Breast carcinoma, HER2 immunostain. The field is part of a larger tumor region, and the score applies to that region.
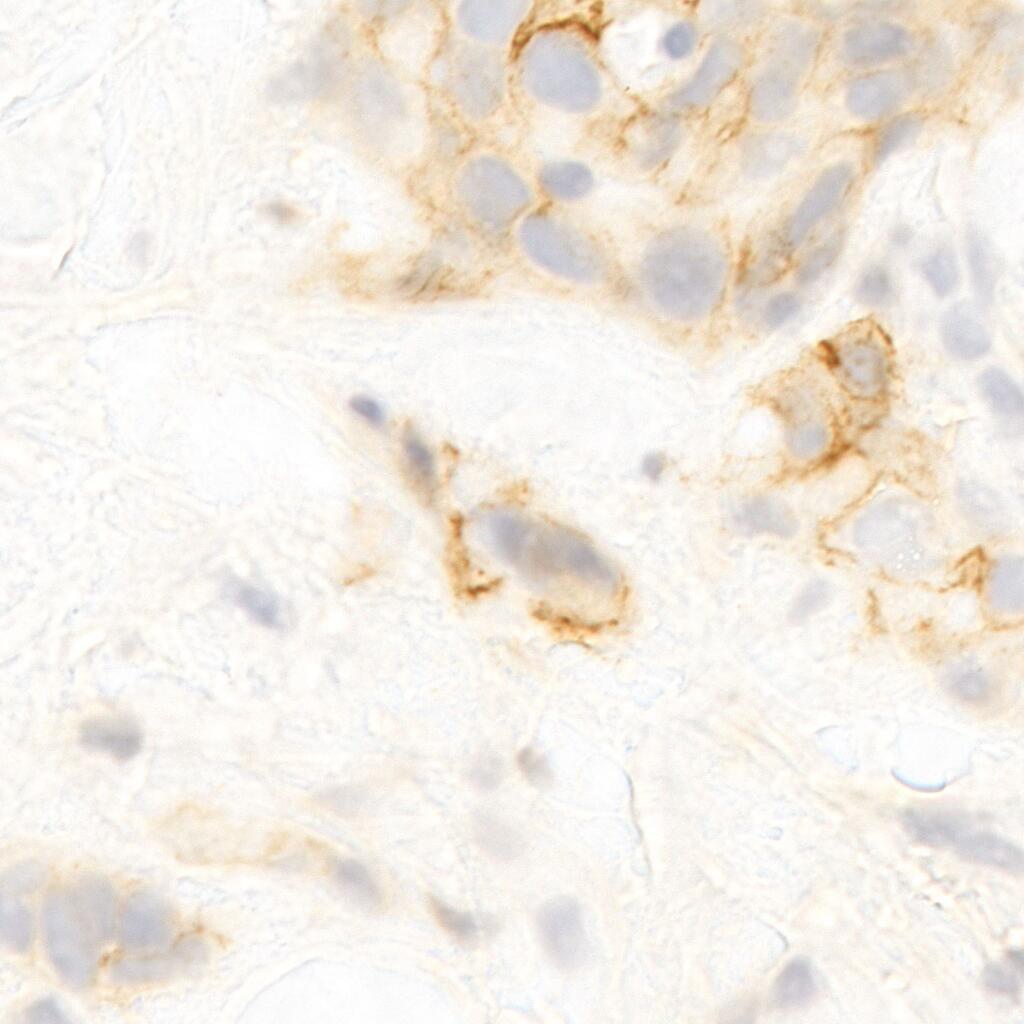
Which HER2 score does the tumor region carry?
The region scores 1+, a score defined as faint or weak, incomplete membrane staining. The result is negative.